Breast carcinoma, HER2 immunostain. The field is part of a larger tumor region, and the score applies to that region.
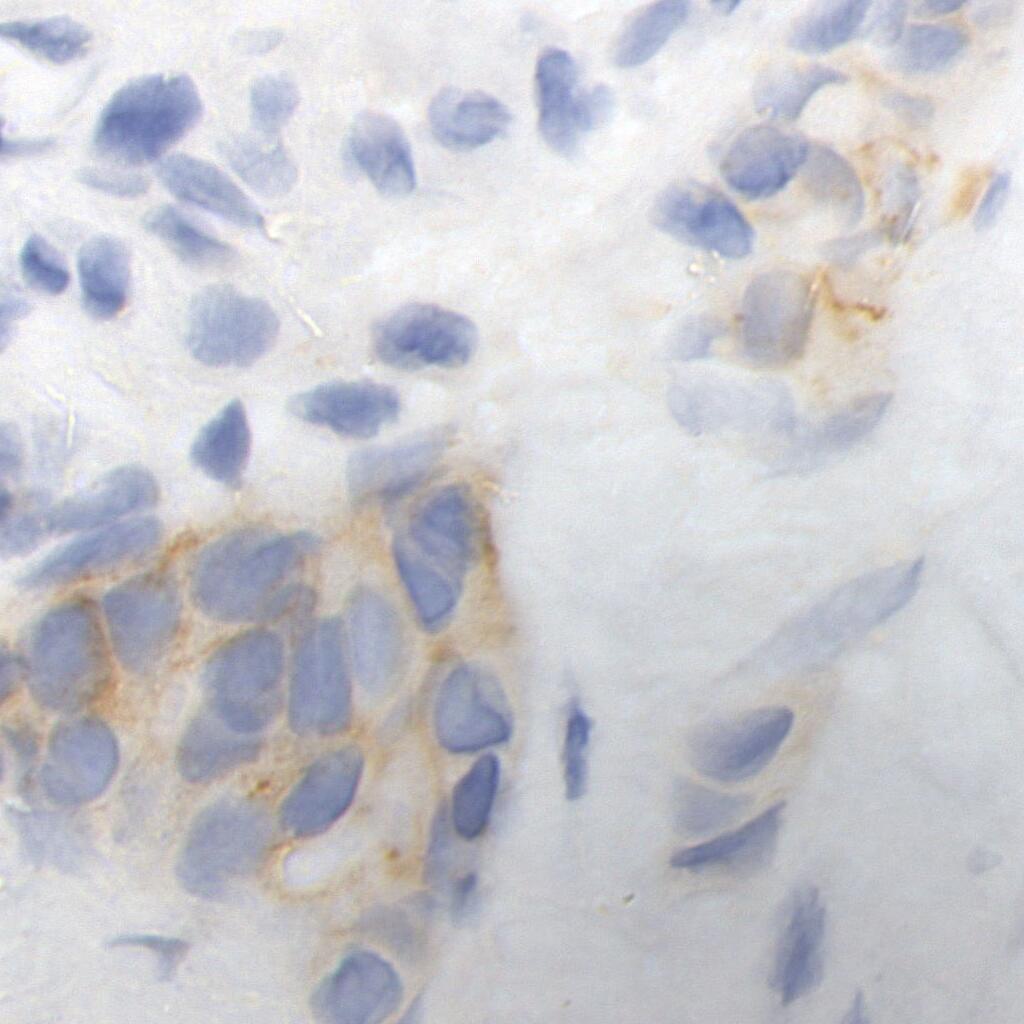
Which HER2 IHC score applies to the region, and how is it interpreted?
The region is negative for HER2 by immunohistochemistry (score 1+).